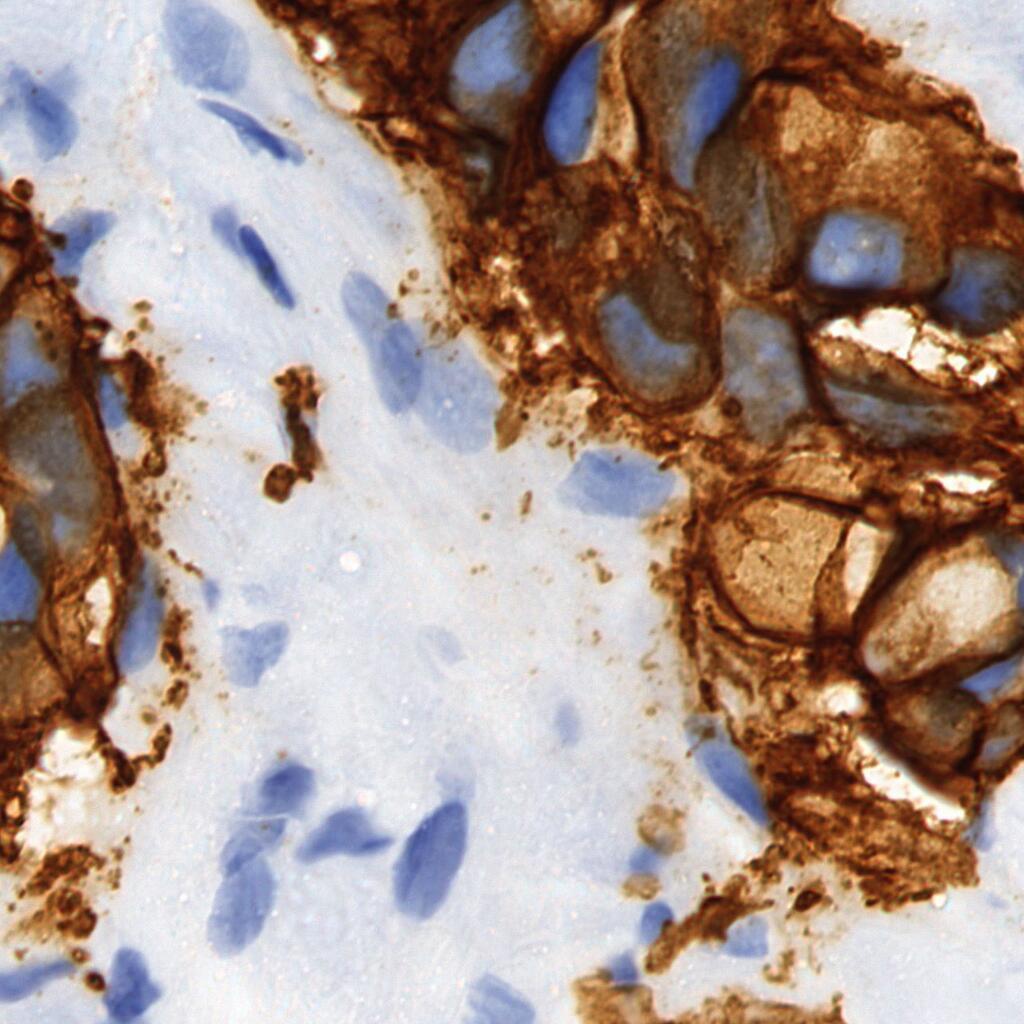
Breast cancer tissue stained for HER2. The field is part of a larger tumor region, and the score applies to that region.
HER2 score of the region: 3+, positive. This score means strong, complete circumferential membrane staining in more than 10% of tumor cells.